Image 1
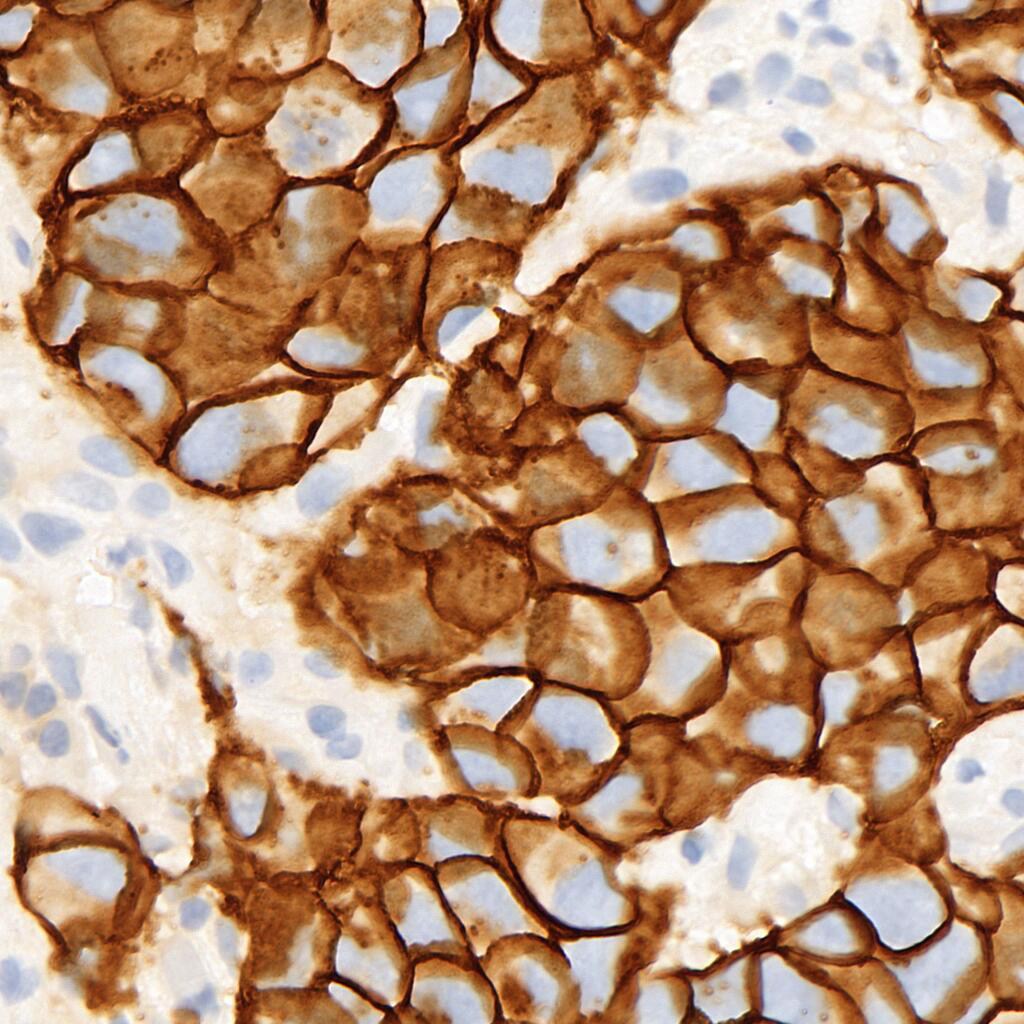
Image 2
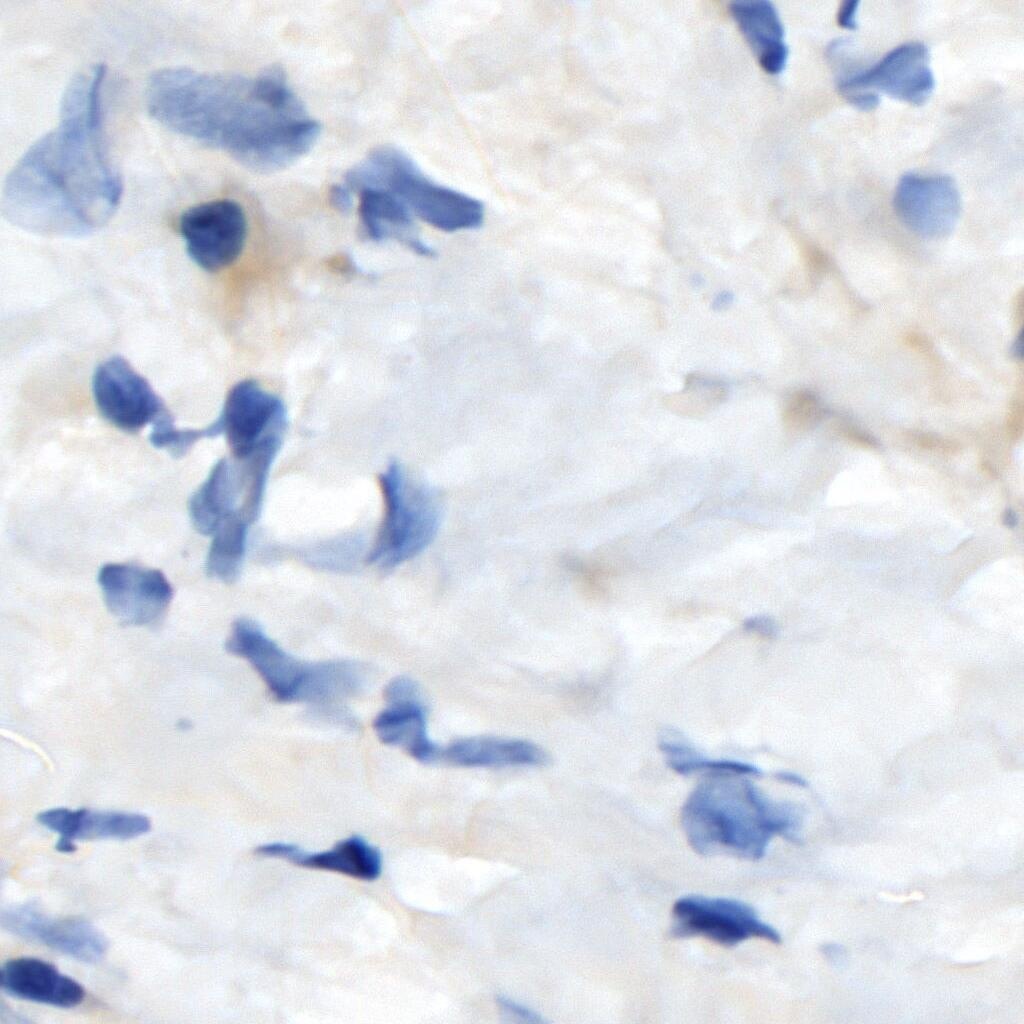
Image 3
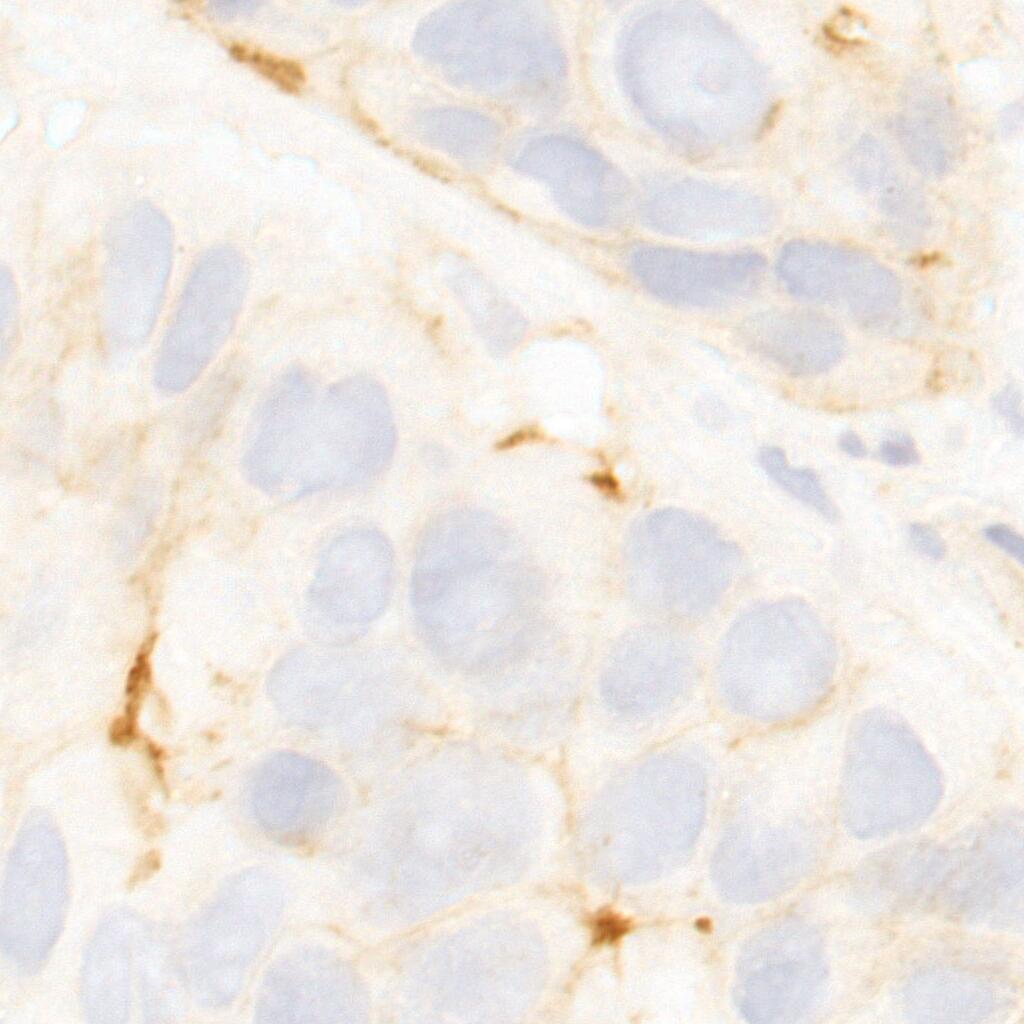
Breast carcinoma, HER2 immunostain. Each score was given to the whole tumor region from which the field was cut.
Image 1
Region's HER2 IHC score: 3+, positive.
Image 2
The region scores 0, which is negative.
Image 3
IHC score of the tumor region: 1+, negative.